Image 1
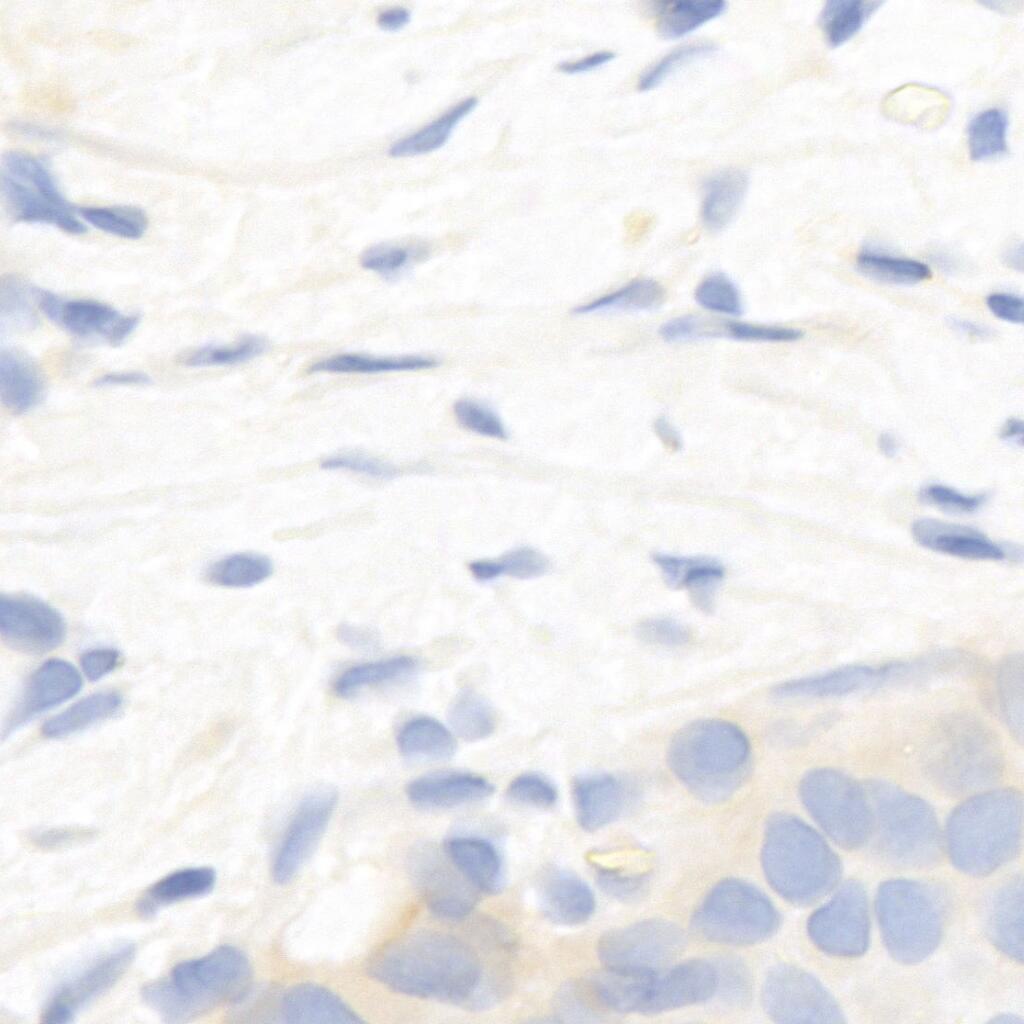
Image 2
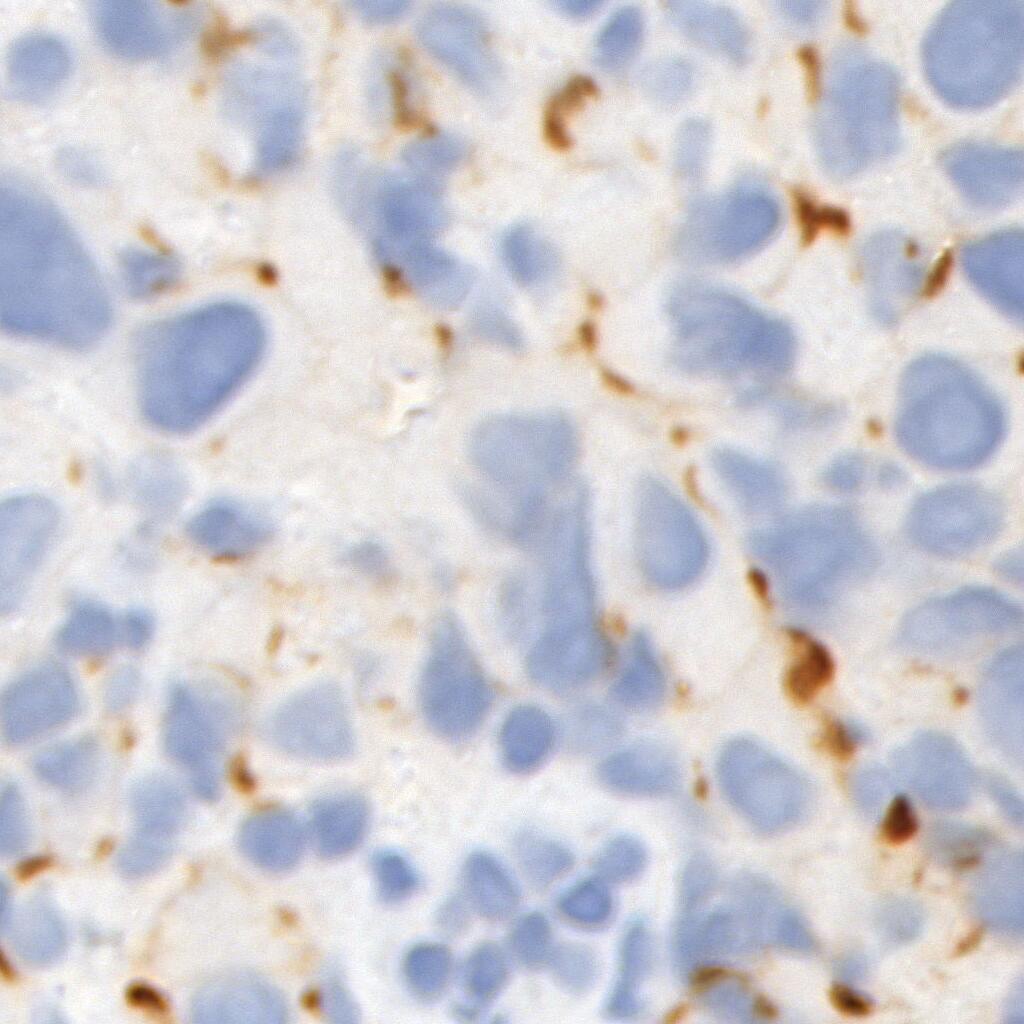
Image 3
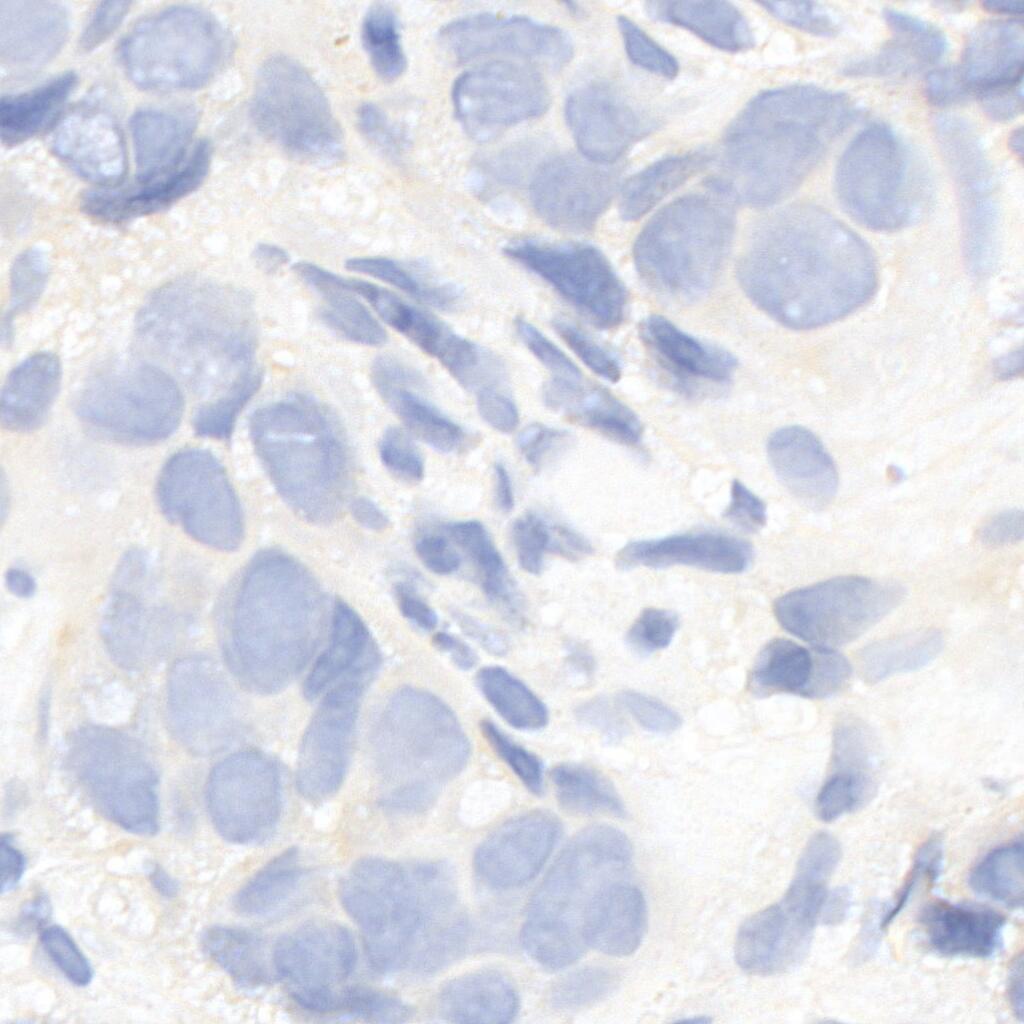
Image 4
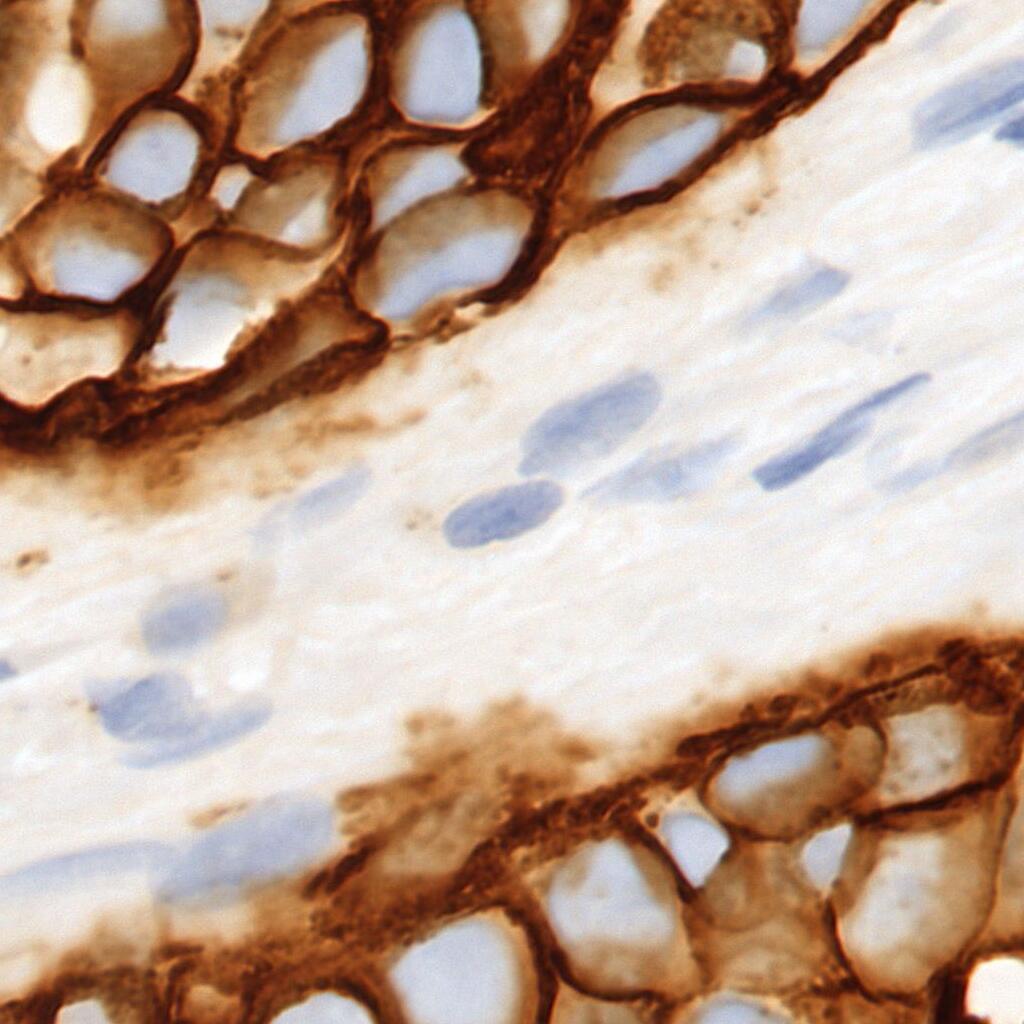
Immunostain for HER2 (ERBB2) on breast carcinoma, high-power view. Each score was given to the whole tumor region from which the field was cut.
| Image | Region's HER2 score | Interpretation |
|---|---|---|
| 1 | 0 | negative |
| 2 | 1+ | negative |
| 3 | 0 | negative |
| 4 | 3+ | positive |